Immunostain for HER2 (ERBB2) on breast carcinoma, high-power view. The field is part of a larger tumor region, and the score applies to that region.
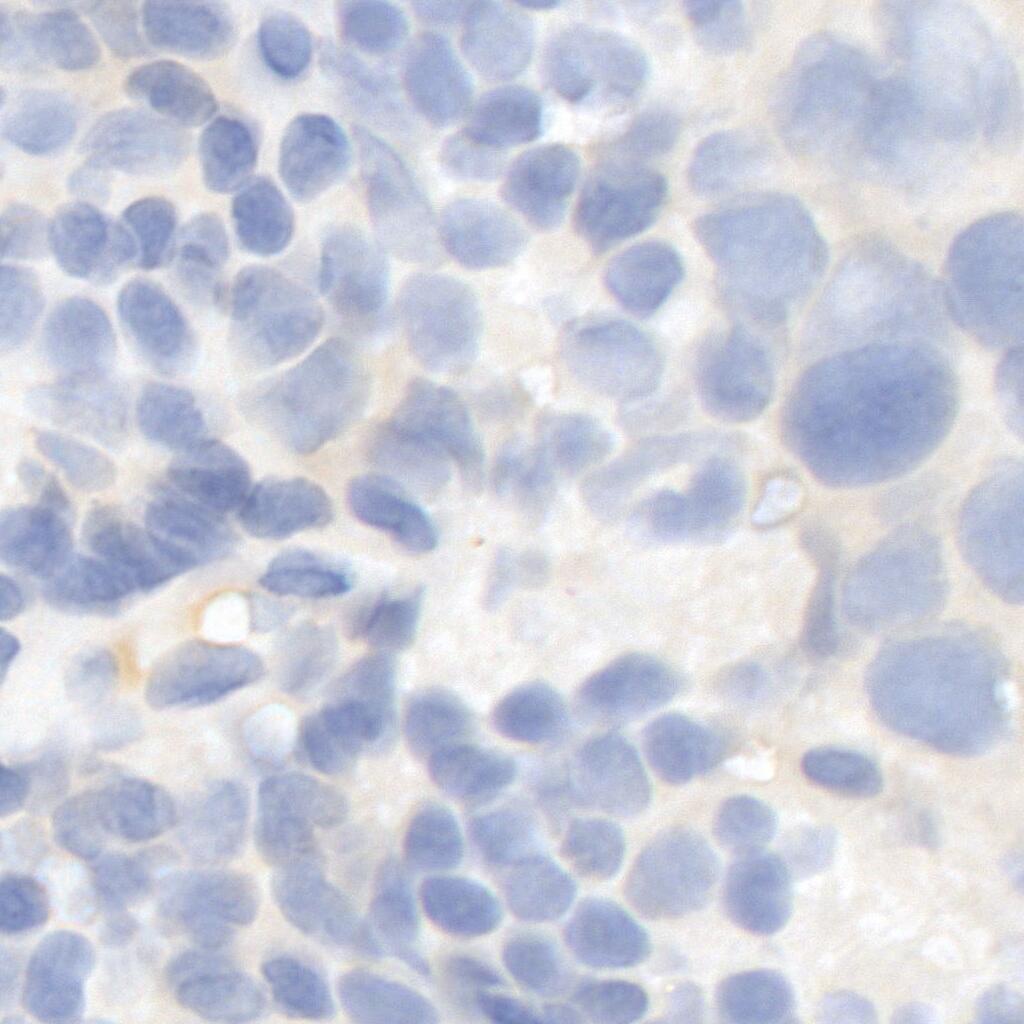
The region is negative for HER2 by immunohistochemistry (score 0).